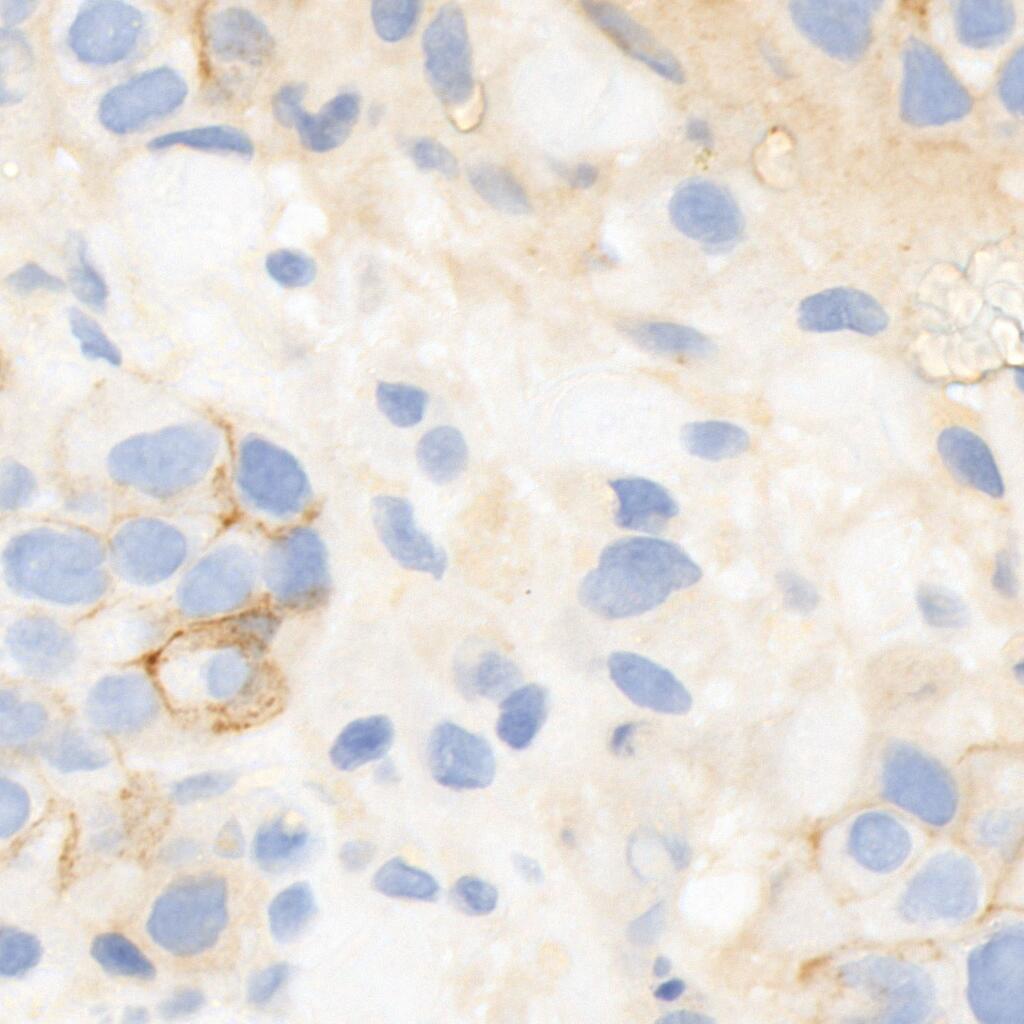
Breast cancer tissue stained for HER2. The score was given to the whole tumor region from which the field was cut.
{"region_her2_score": "1+", "interpretation": "negative"}